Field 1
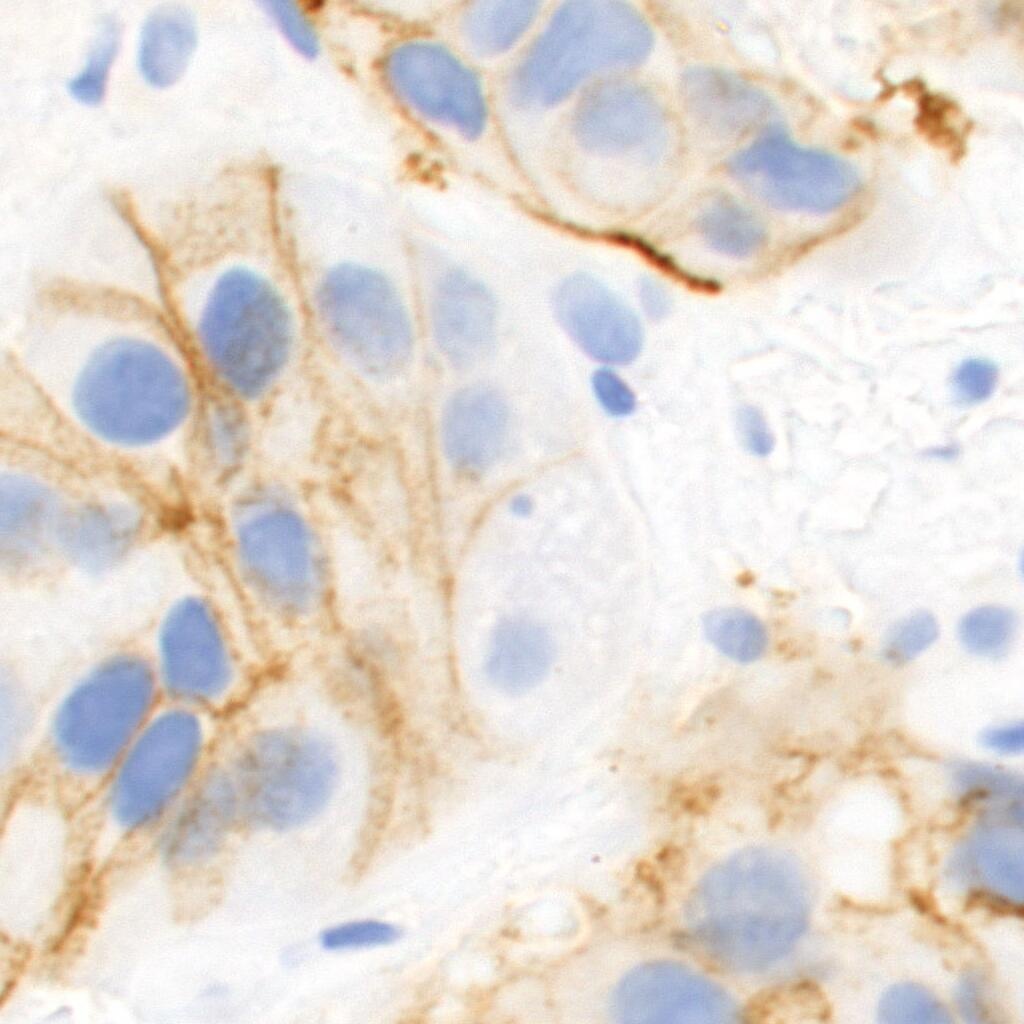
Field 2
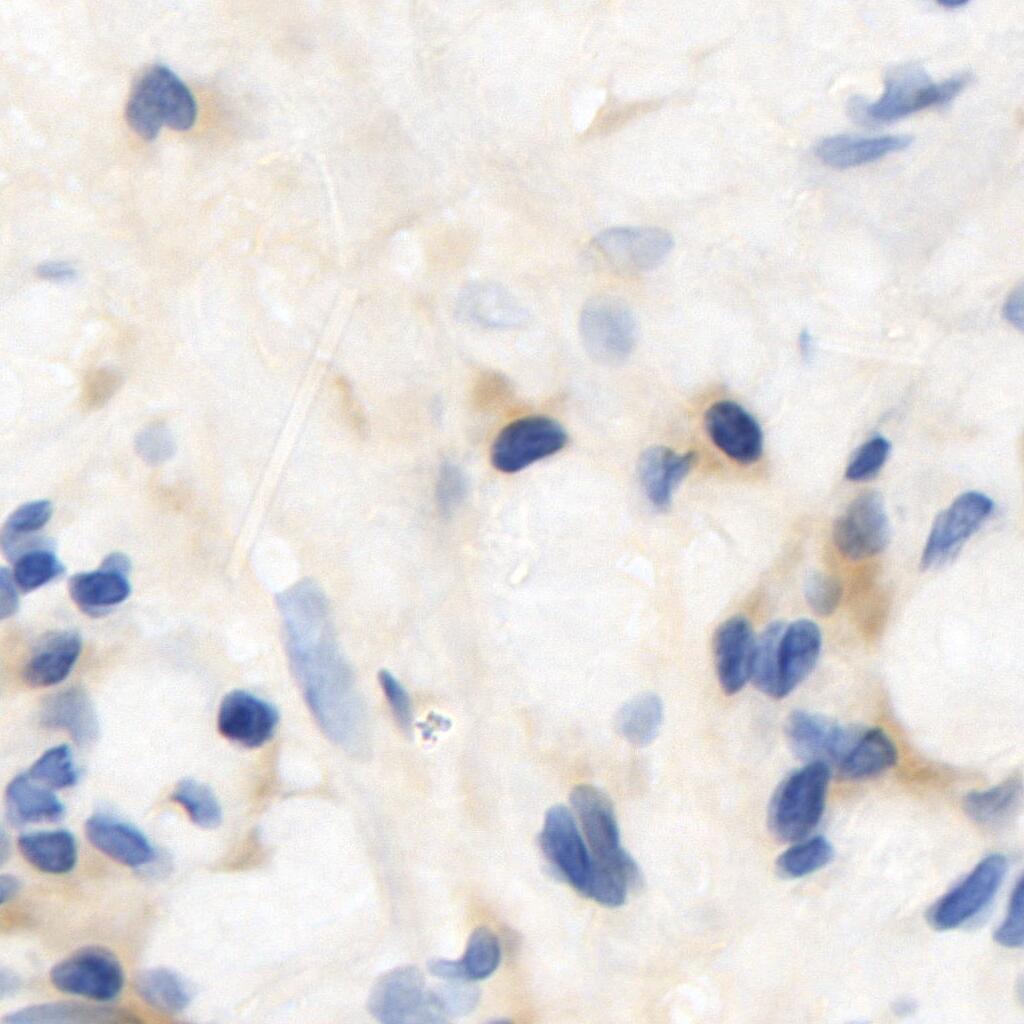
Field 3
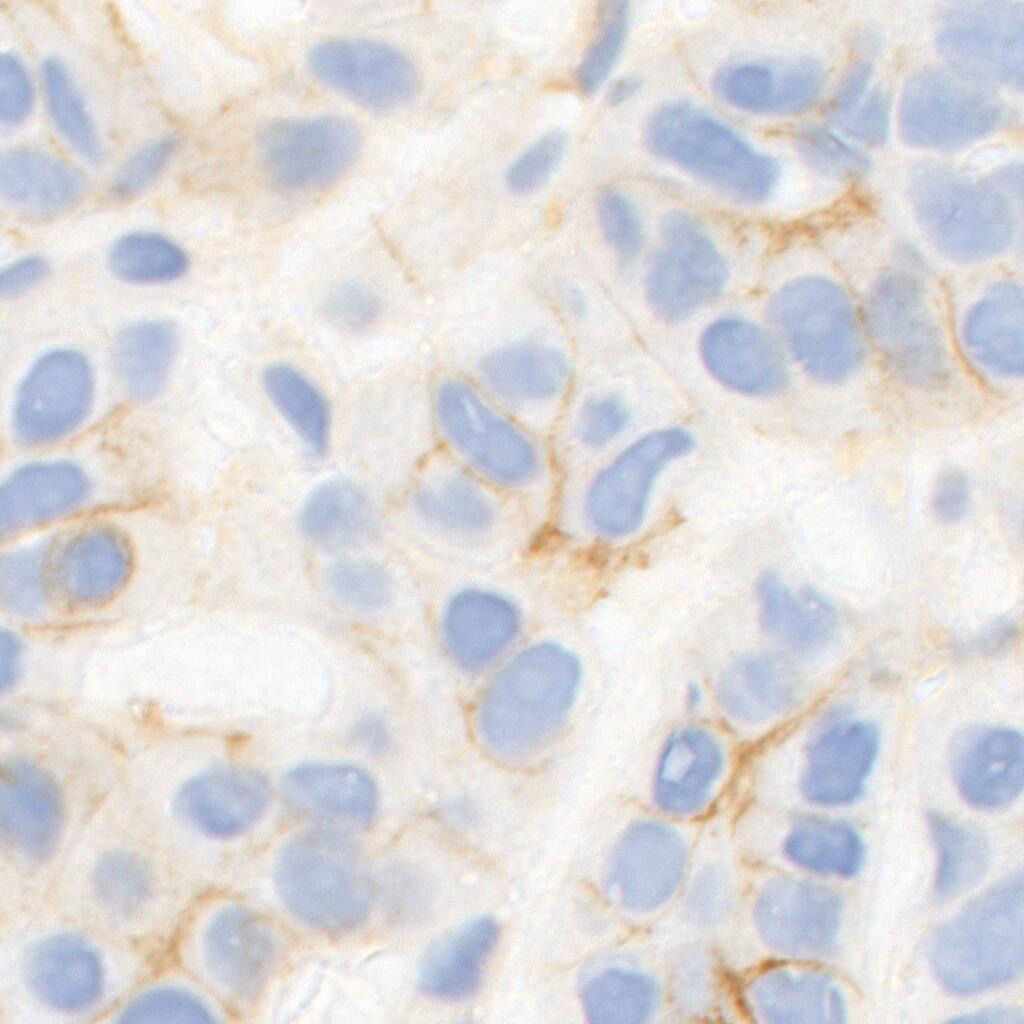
Breast cancer tissue stained for HER2.
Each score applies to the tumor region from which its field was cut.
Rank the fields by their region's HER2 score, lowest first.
Field 2 (0), Field 3 (1+), Field 1 (2+).
Field 1: equivocal.
Field 2: negative.
Field 3: negative.